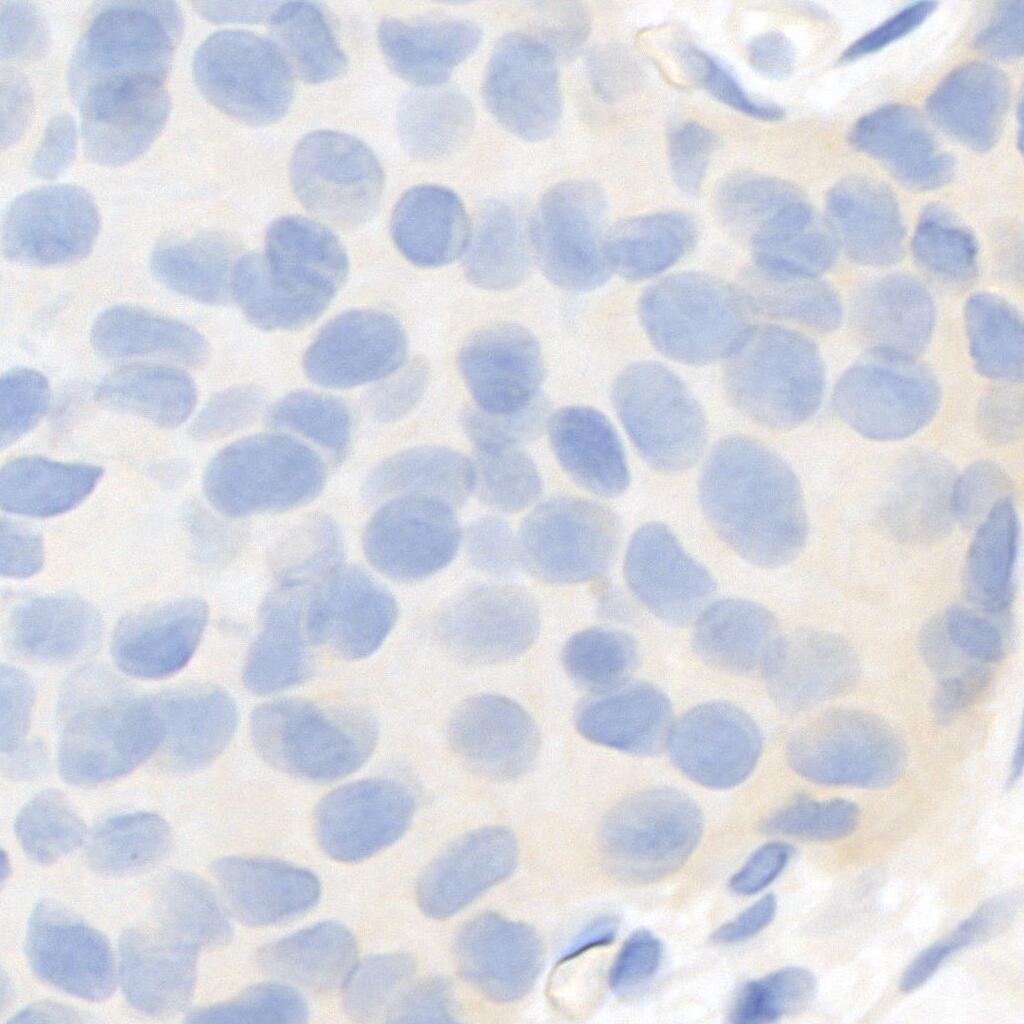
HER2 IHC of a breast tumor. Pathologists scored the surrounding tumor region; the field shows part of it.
{"region_her2_score": "0", "interpretation": "negative"}